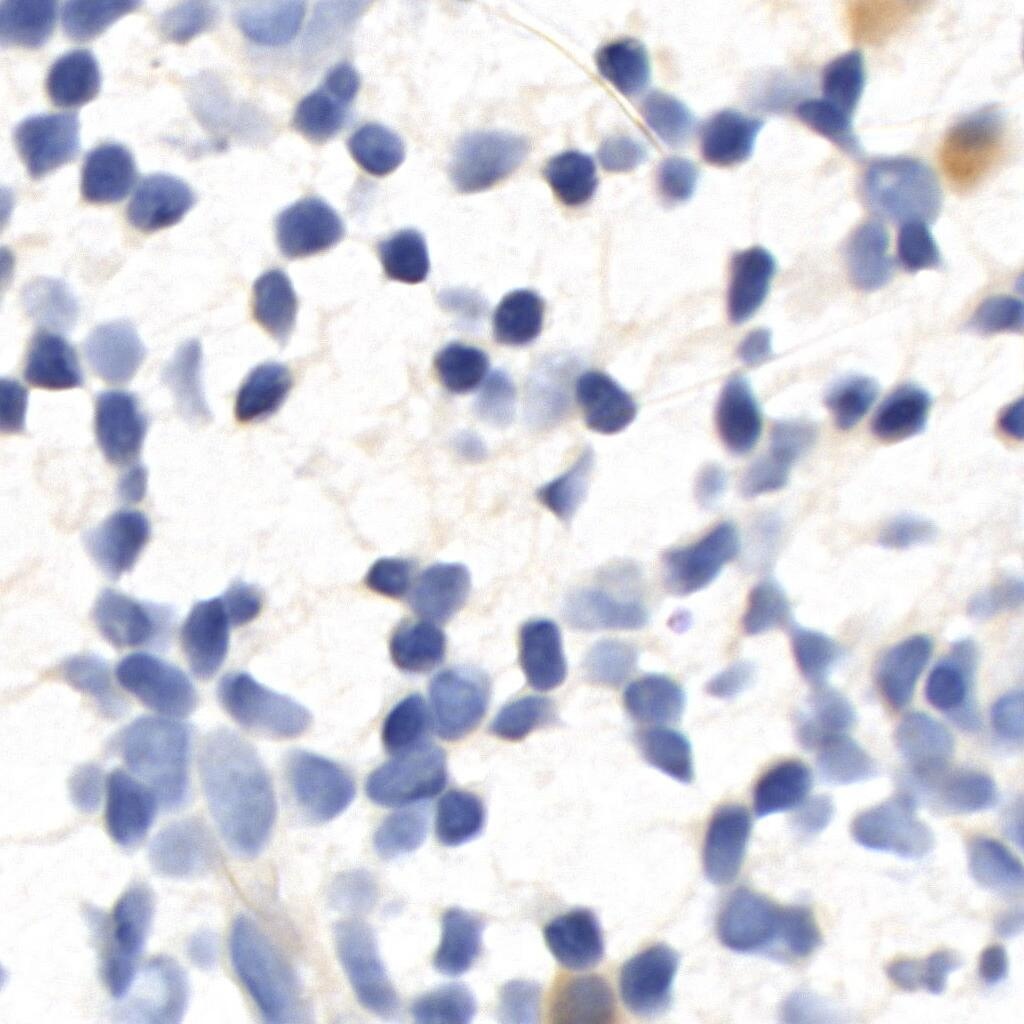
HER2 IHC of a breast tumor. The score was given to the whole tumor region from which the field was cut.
IHC score of the tumor region: 0, negative.